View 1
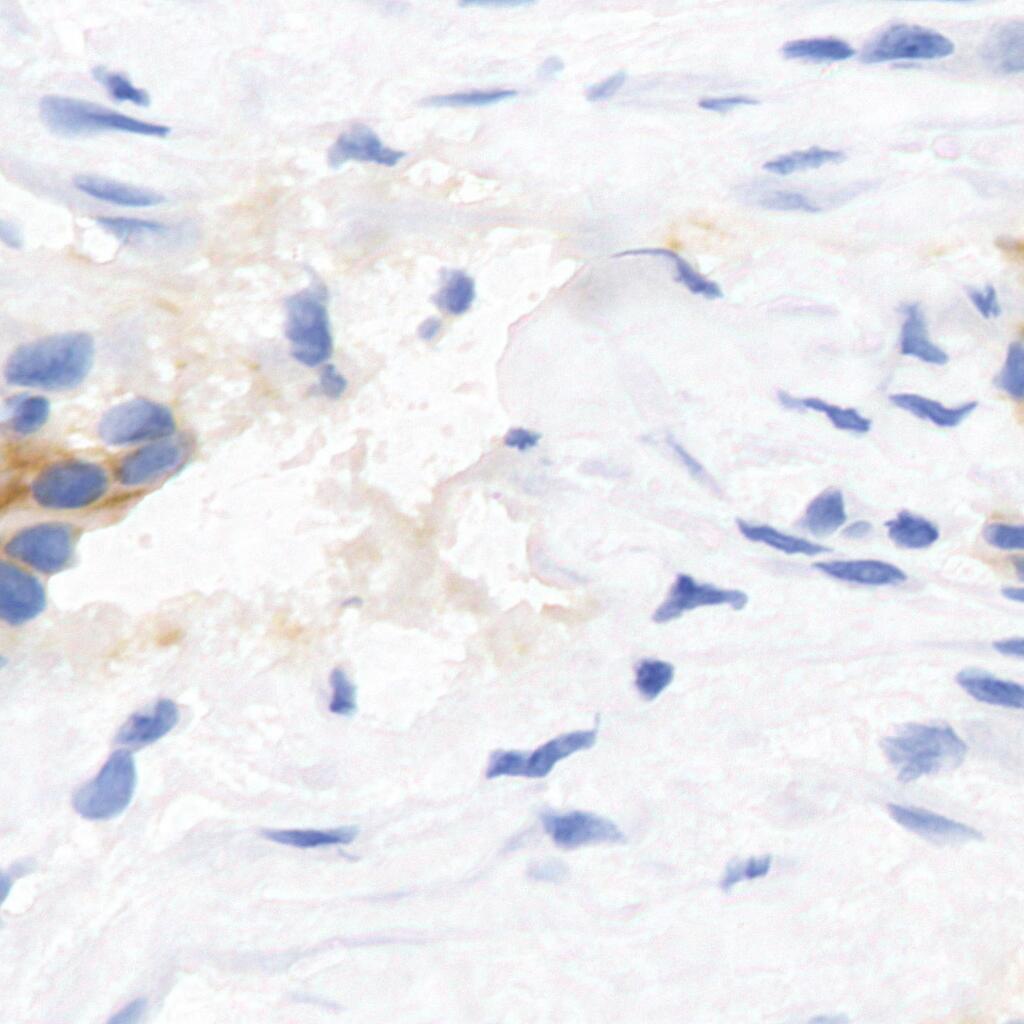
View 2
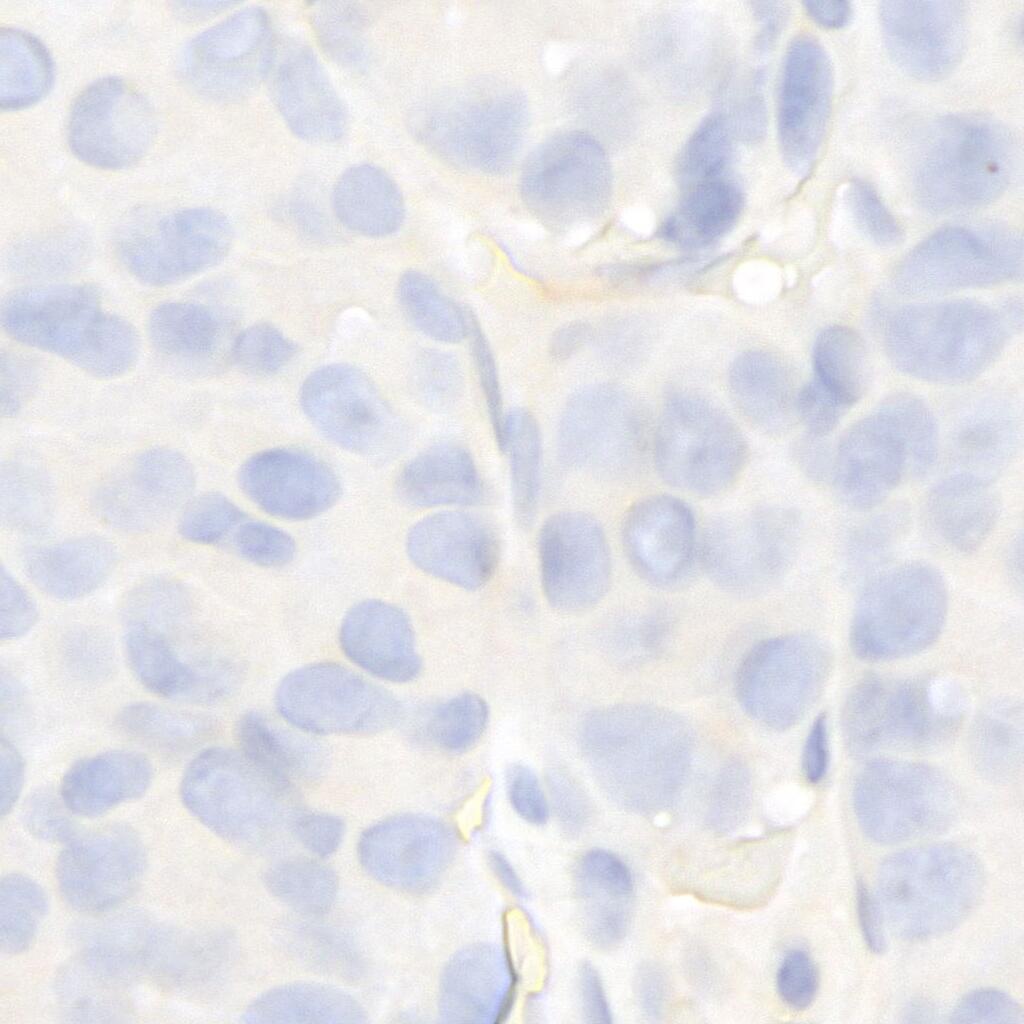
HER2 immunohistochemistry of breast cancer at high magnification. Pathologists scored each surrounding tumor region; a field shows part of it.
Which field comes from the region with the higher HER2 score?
The region of View 1 (1+) scores higher than the region of View 2 (0).
View 1: negative.
View 2: negative.